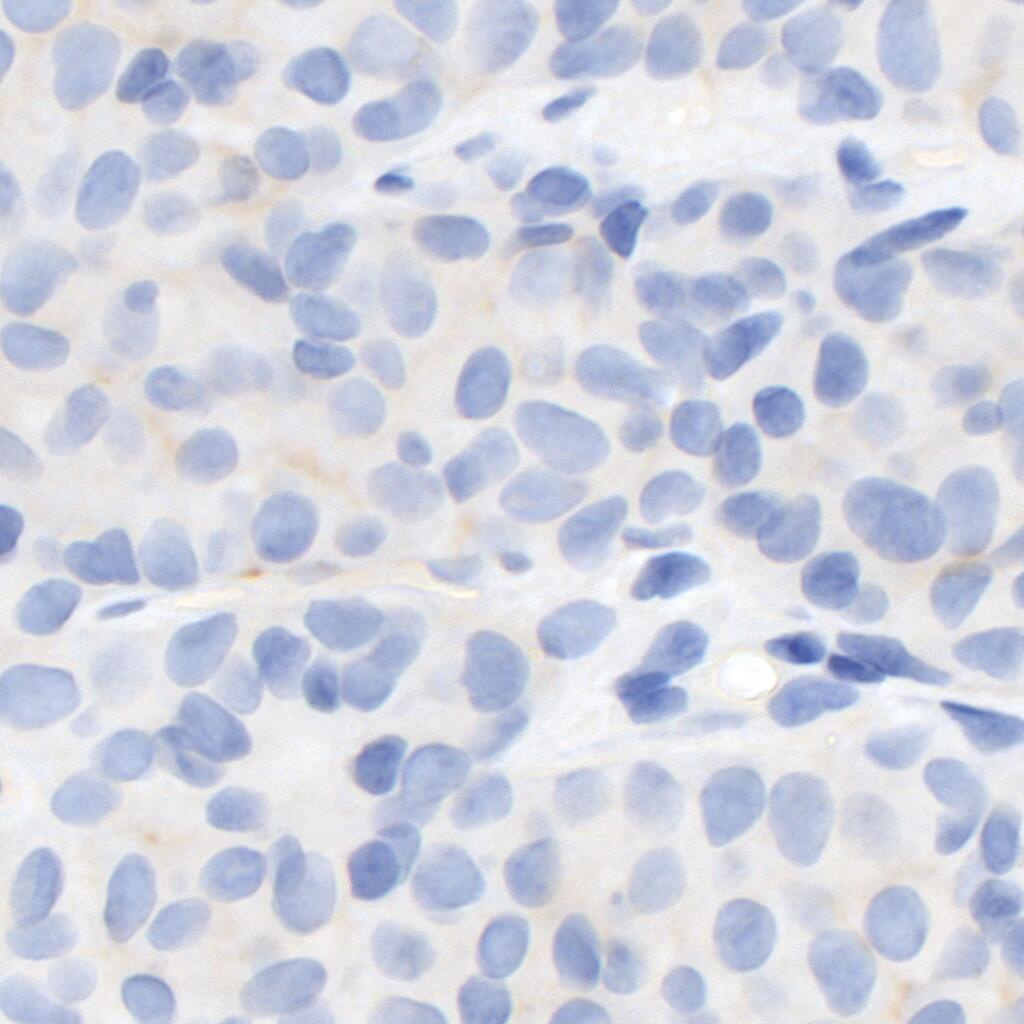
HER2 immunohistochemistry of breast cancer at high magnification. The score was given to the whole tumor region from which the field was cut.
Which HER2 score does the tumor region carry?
The region is negative for HER2 by immunohistochemistry (score 0).